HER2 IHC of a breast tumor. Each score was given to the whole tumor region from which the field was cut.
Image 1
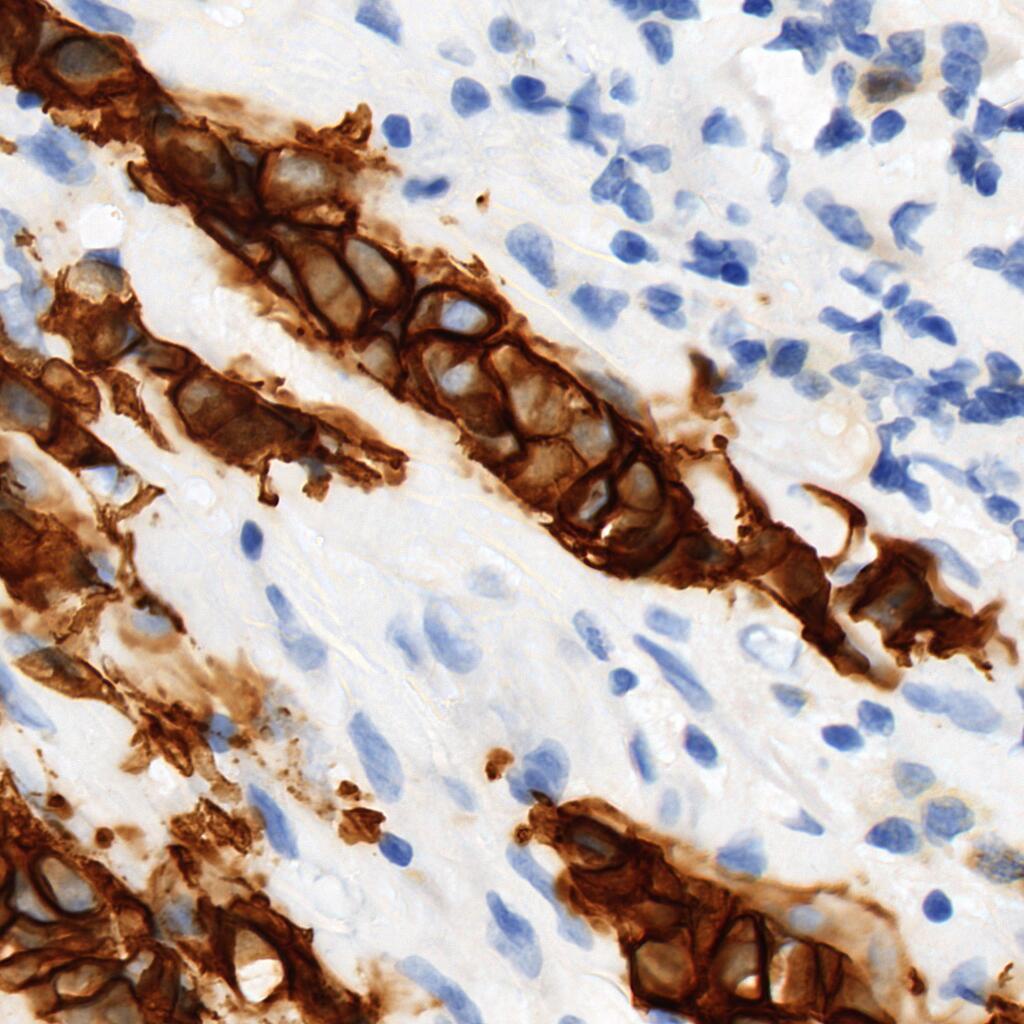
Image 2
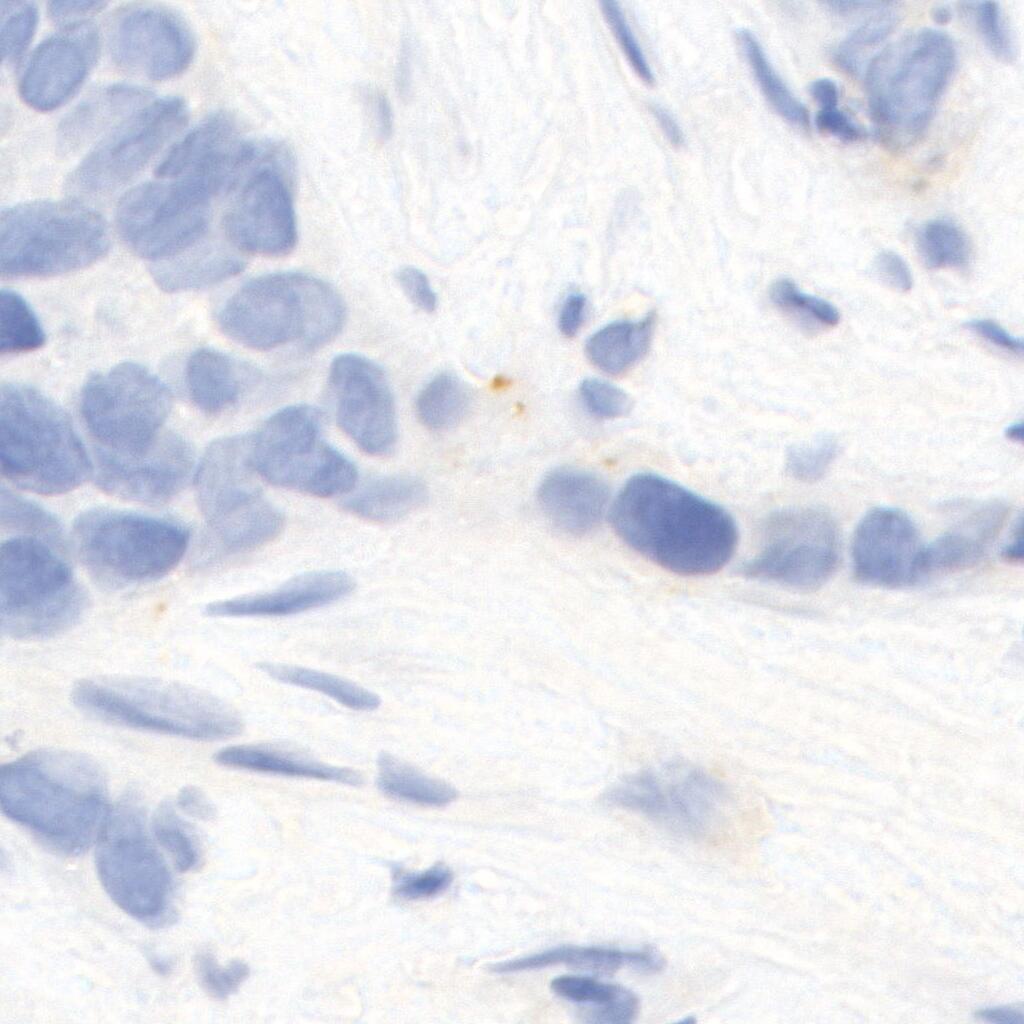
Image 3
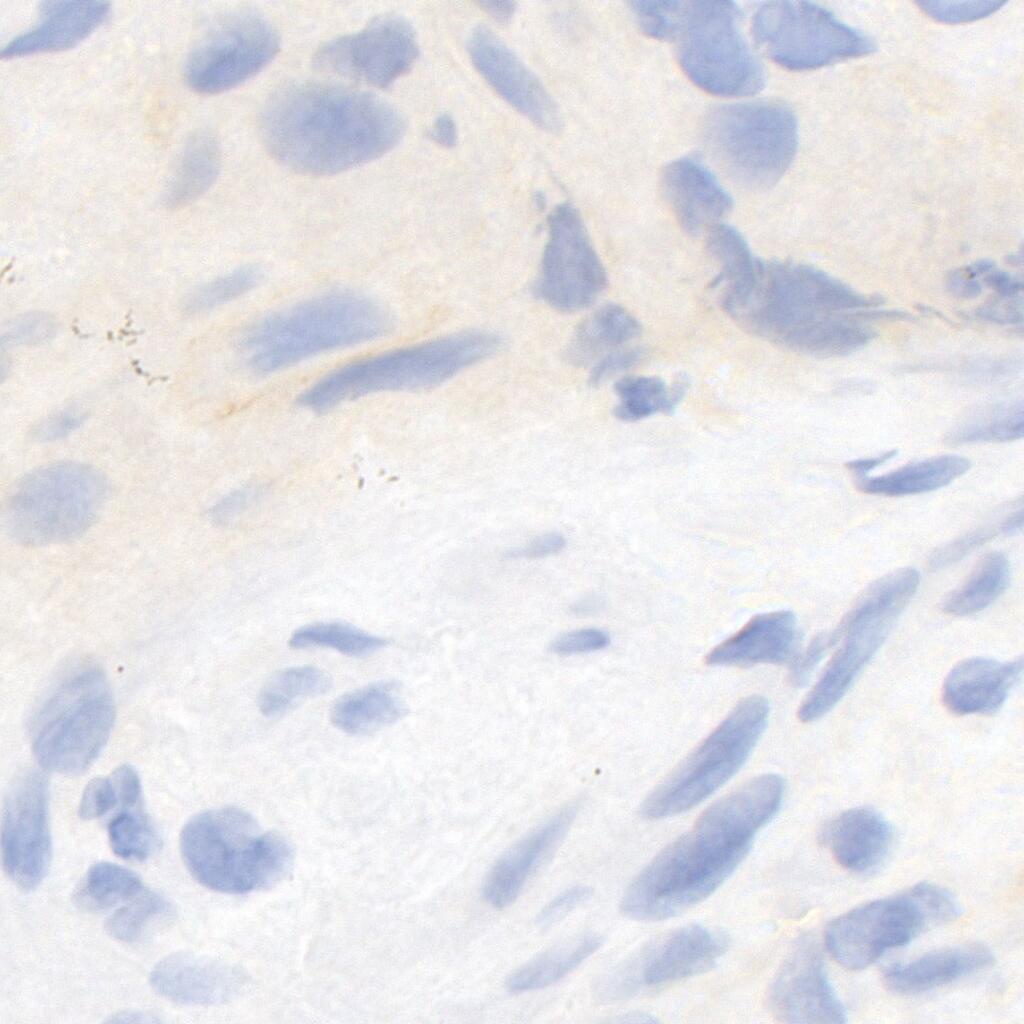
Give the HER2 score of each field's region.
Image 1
The region scores 3+, a score defined as strong, complete circumferential membrane staining in more than 10% of tumor cells. The result is positive.
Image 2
Region's HER2 IHC score: 0, negative.
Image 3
IHC score of the tumor region: 0 (negative).